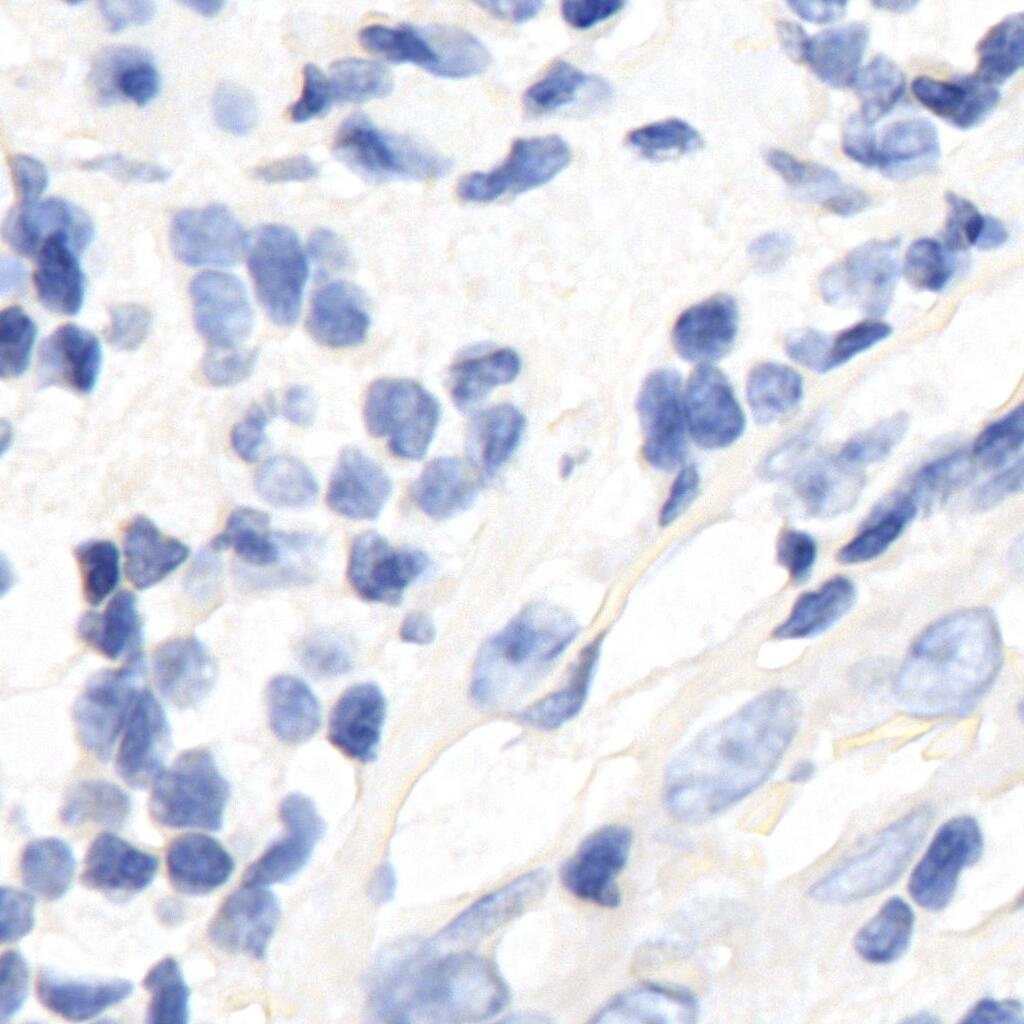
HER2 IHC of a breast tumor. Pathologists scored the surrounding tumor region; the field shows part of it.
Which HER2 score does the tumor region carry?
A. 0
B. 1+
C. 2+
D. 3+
A. 0